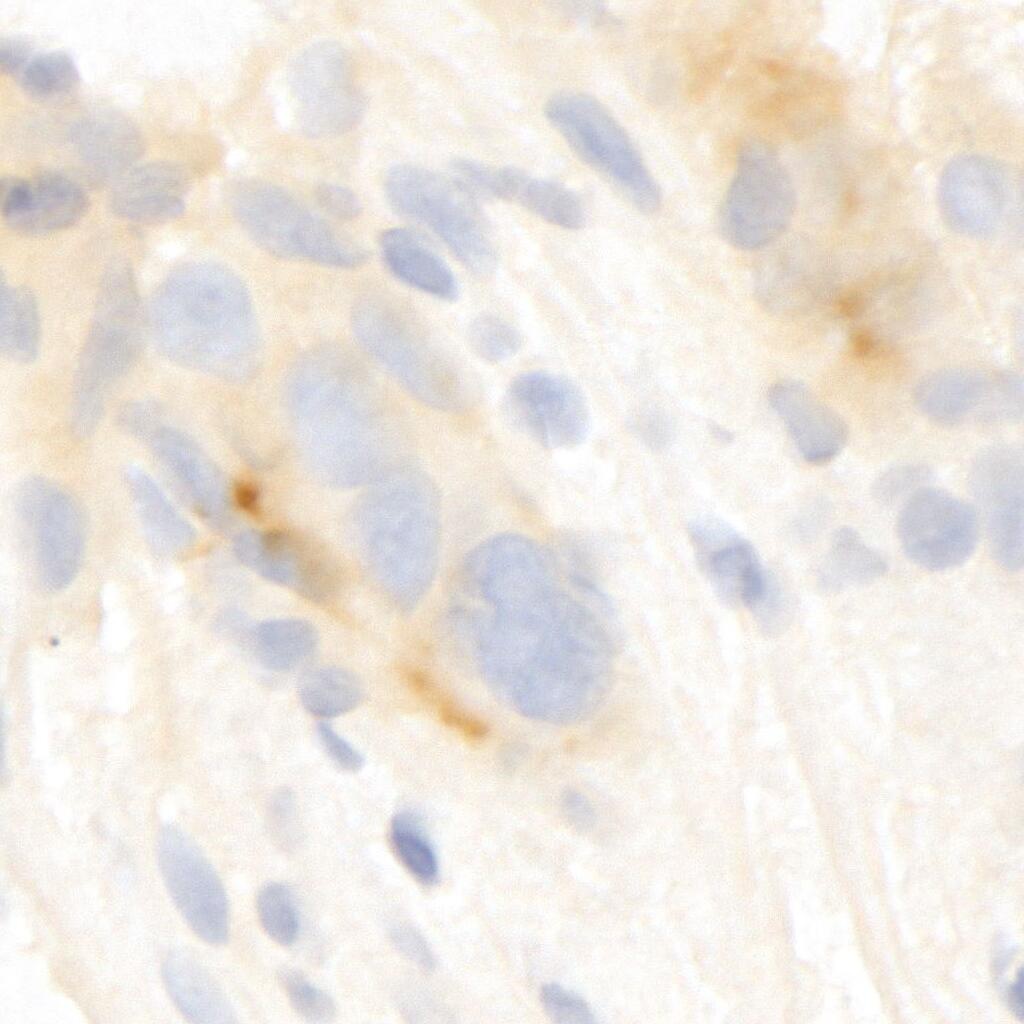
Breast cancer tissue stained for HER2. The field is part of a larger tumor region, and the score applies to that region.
Region's HER2 IHC score: 1+
Interpretation: negative